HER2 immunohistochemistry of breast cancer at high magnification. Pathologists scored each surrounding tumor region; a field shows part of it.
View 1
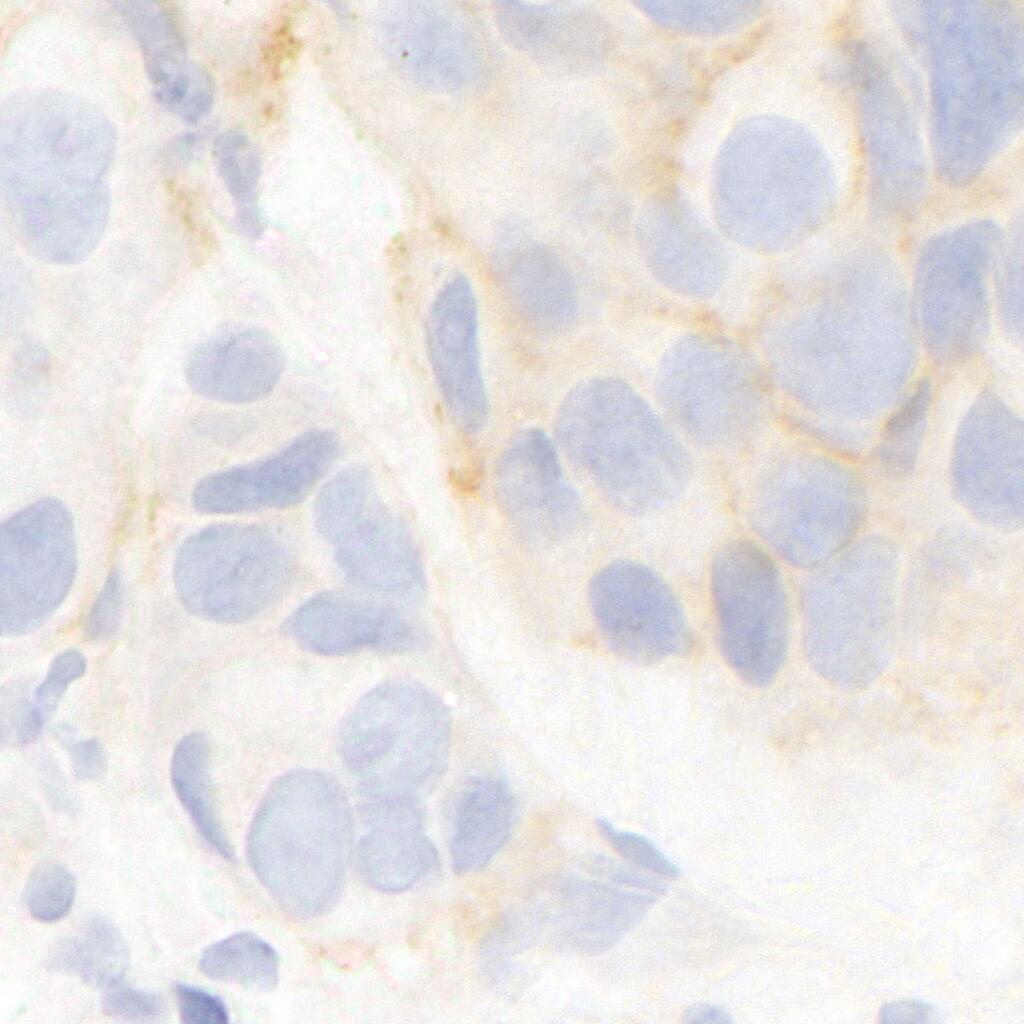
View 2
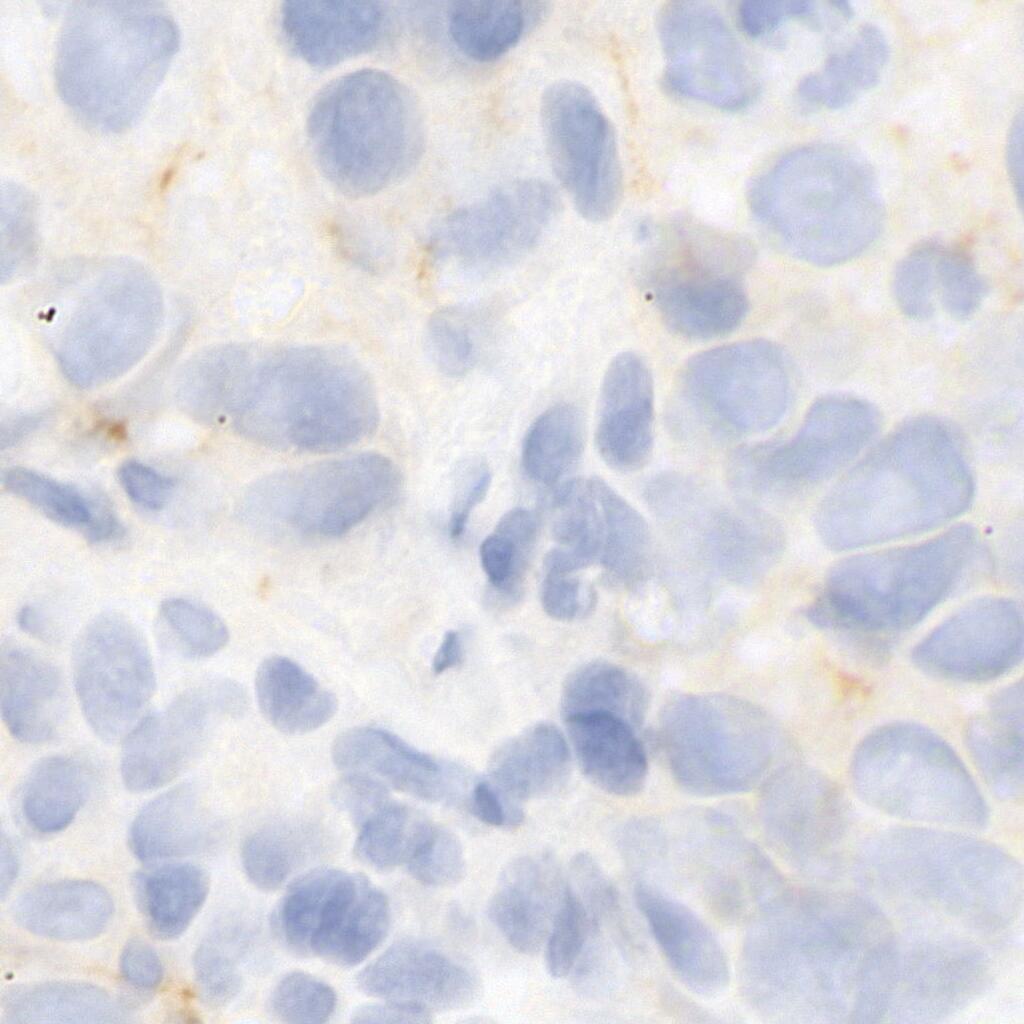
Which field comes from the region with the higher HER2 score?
The region of View 1 (1+) scores higher than the region of View 2 (0).
View 1: negative.
View 2: negative.